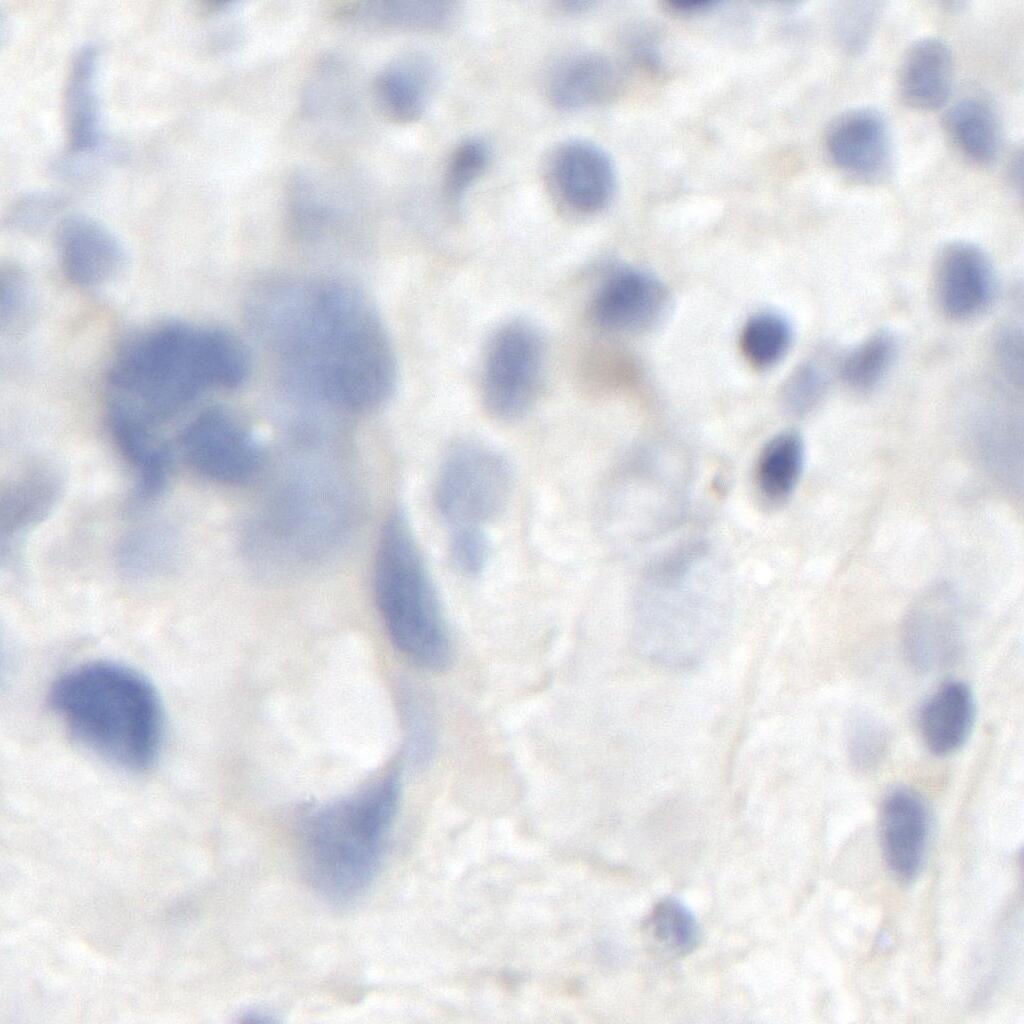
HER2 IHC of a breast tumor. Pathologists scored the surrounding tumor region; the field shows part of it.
The region scores 1+, which is negative.